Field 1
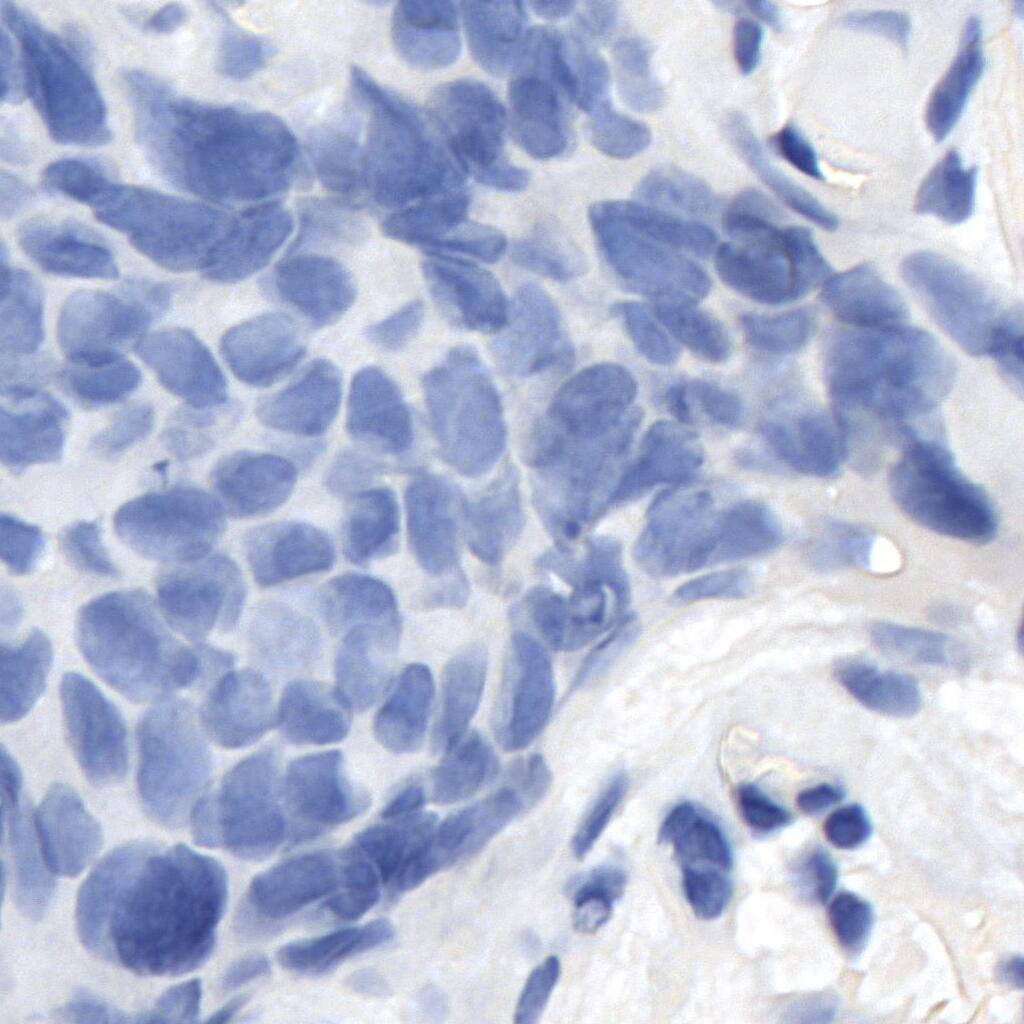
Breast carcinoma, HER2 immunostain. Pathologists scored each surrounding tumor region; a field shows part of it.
{"region_her2_ihc_score": "0", "interpretation": "negative"}
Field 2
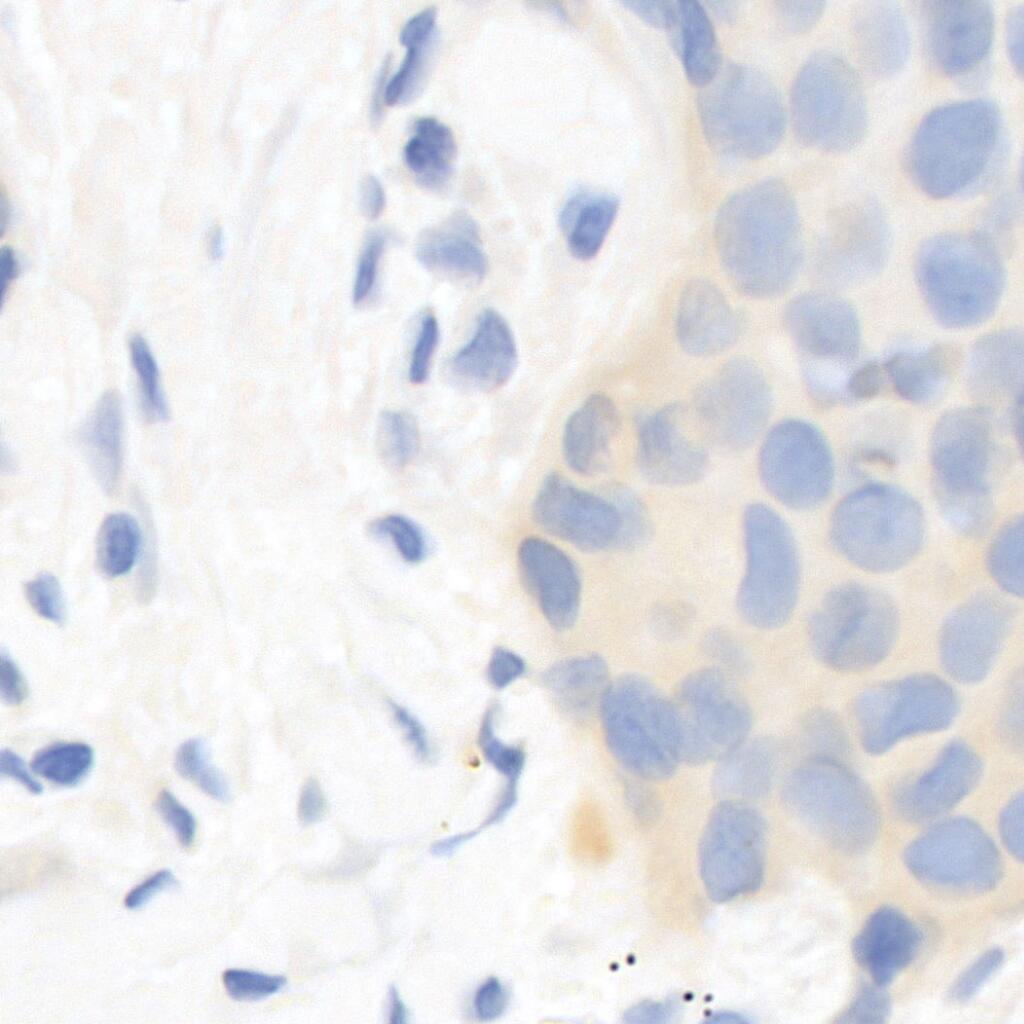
{"region_her2_ihc_score": "0", "interpretation": "negative"}